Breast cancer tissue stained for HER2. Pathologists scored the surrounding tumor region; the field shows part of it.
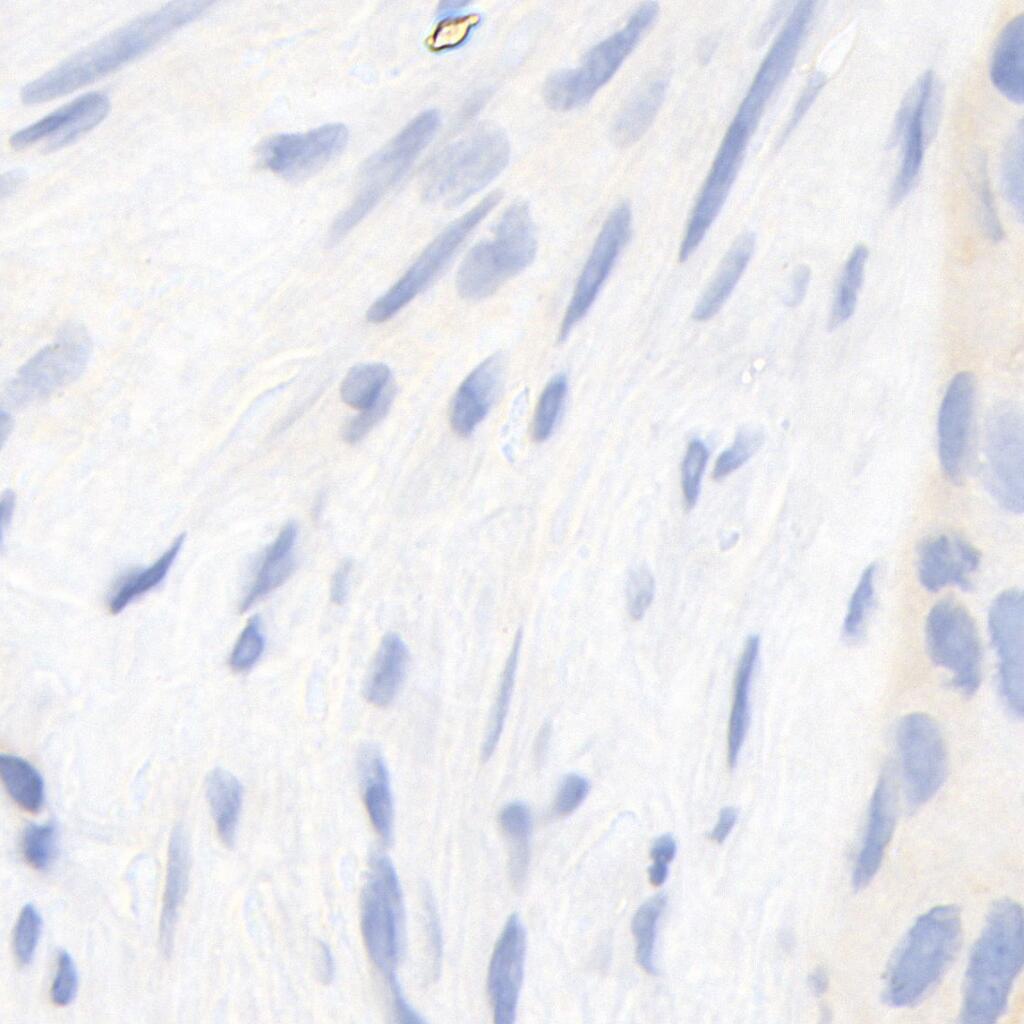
IHC score of the tumor region: 0
Interpretation: negative